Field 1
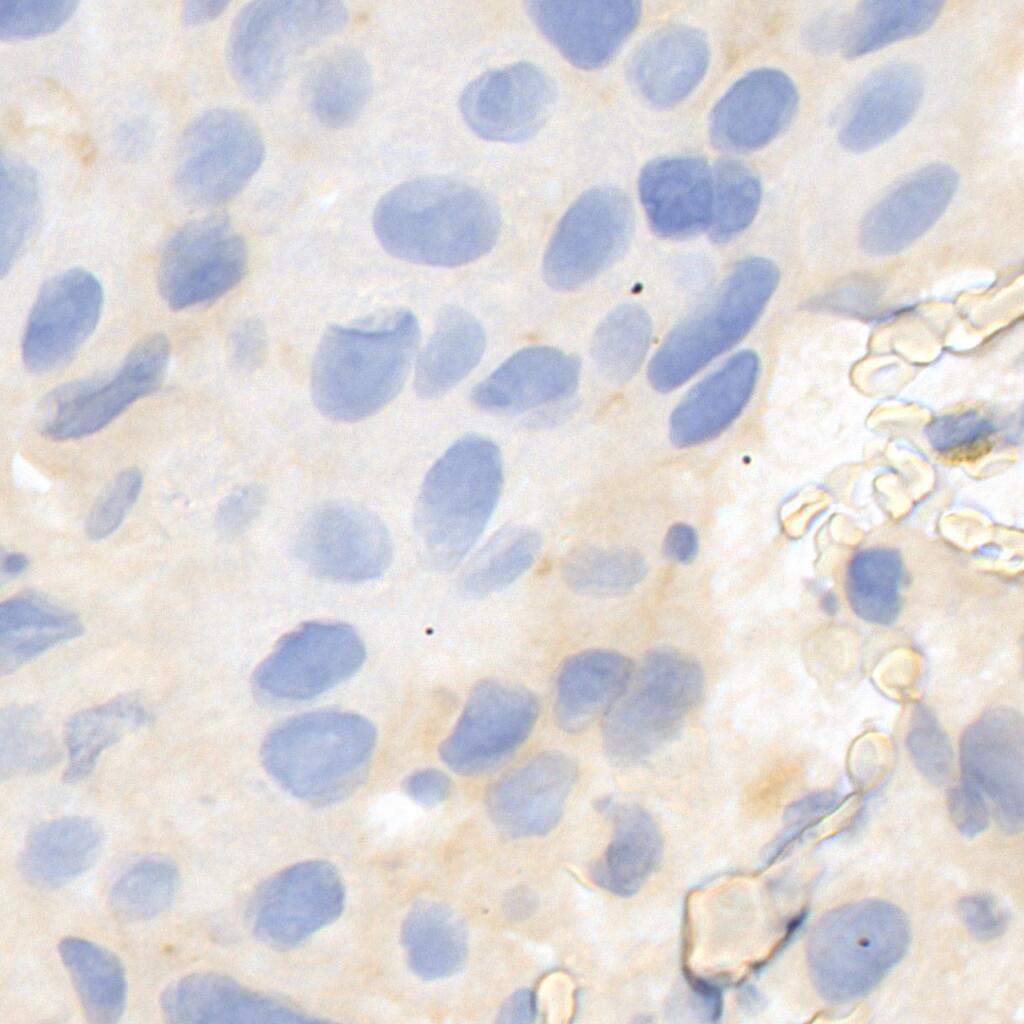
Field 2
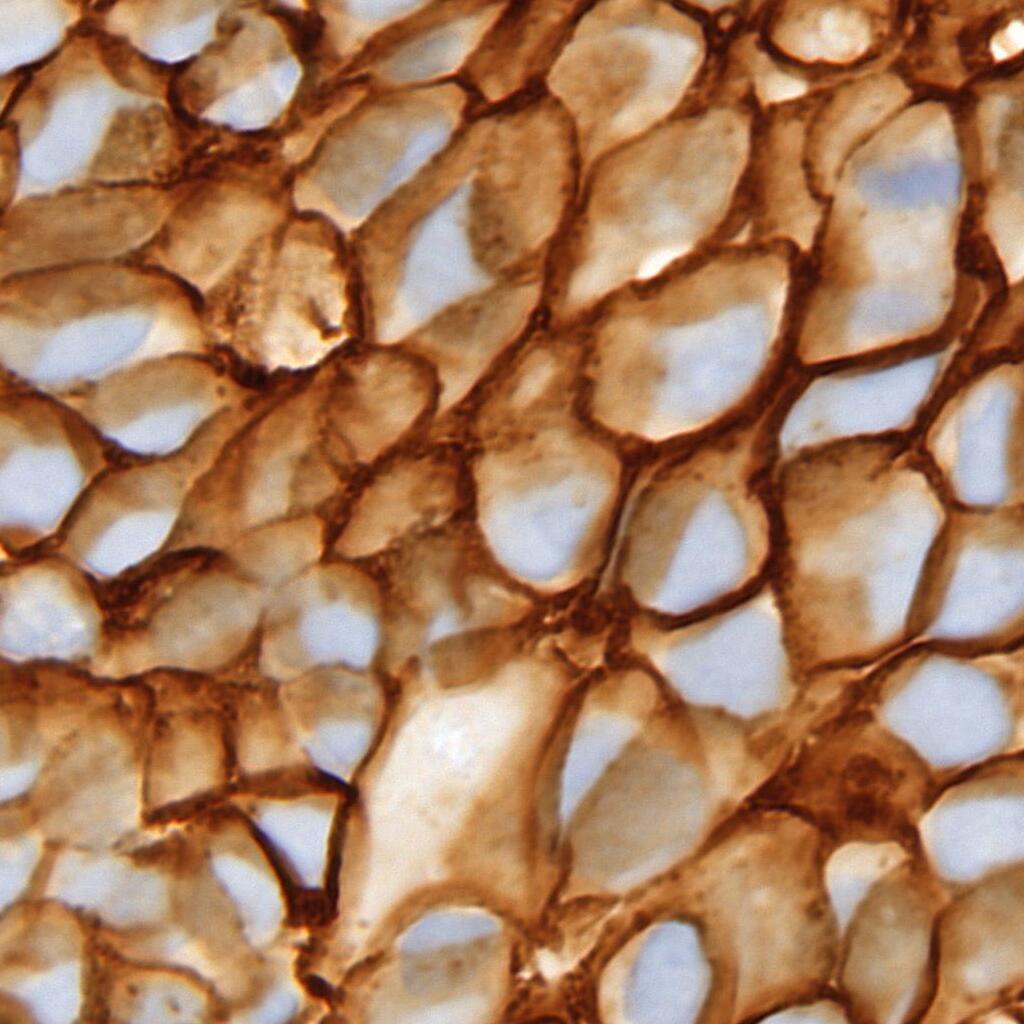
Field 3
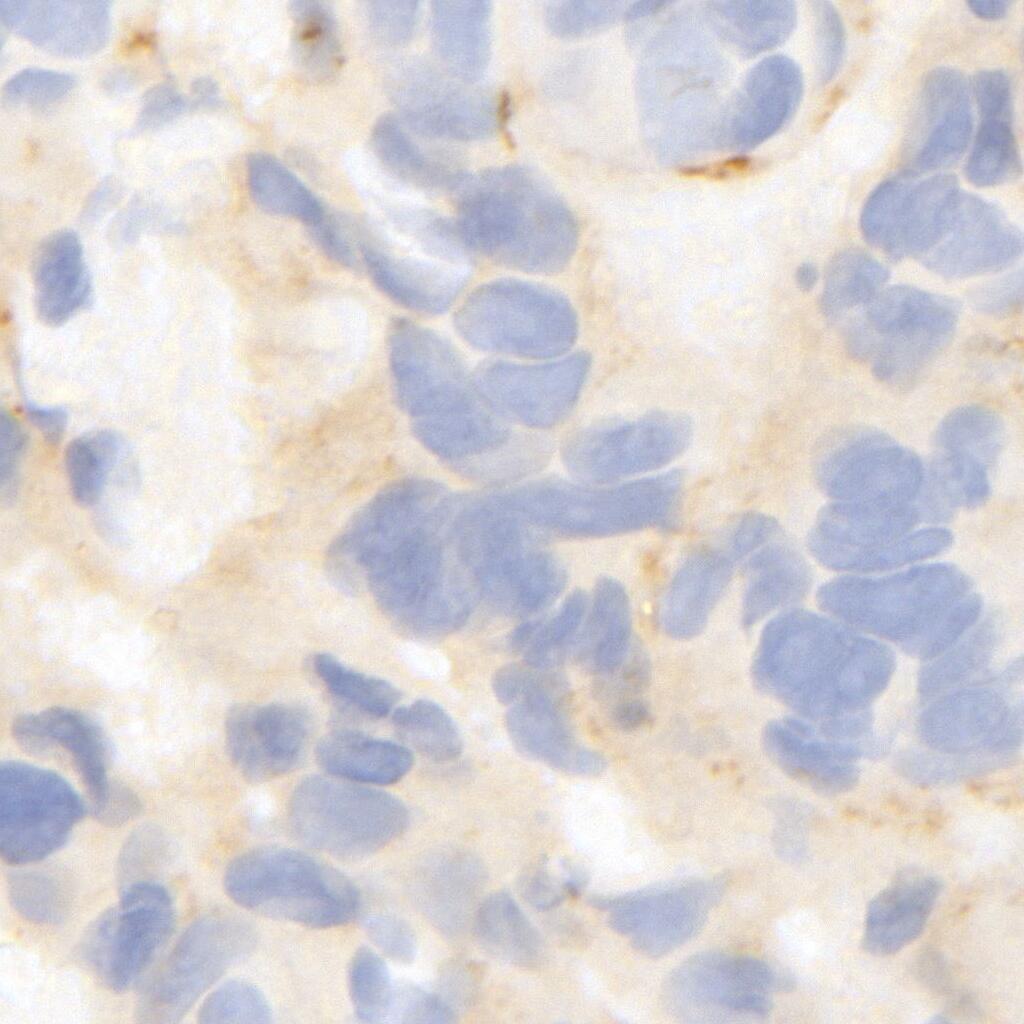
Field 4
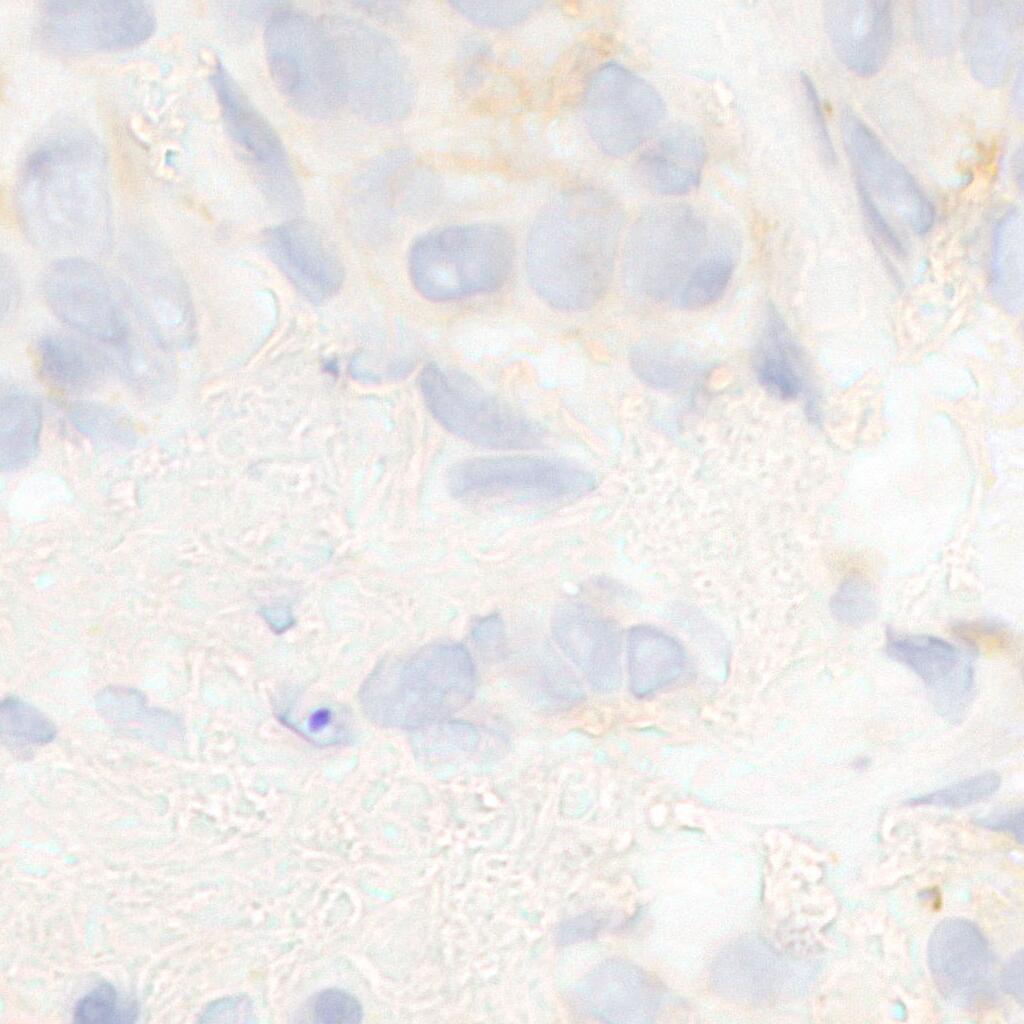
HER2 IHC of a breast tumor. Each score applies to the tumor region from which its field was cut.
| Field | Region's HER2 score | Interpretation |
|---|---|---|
| 1 | 0 | negative |
| 2 | 3+ | positive |
| 3 | 1+ | negative |
| 4 | 0 | negative |